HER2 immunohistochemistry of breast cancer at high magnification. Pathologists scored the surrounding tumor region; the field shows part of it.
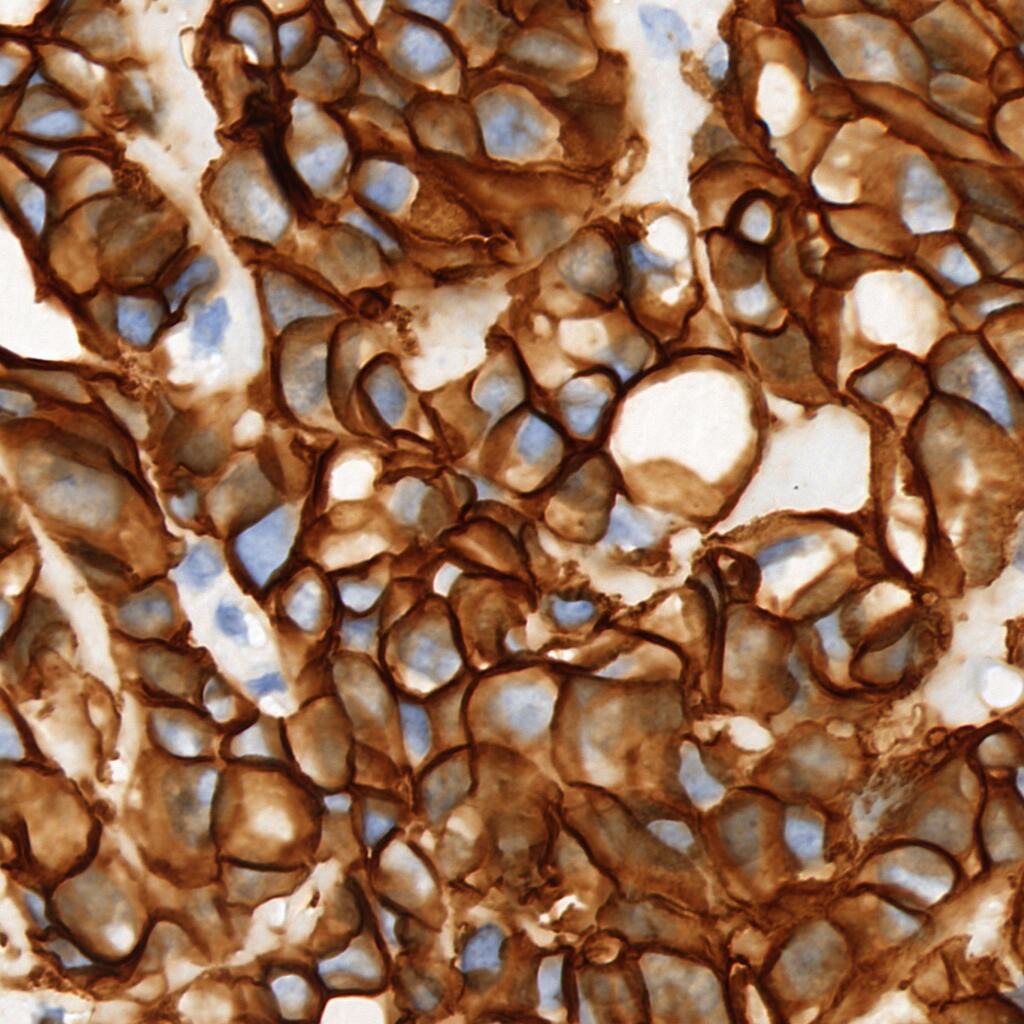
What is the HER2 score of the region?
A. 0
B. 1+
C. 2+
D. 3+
D. 3+